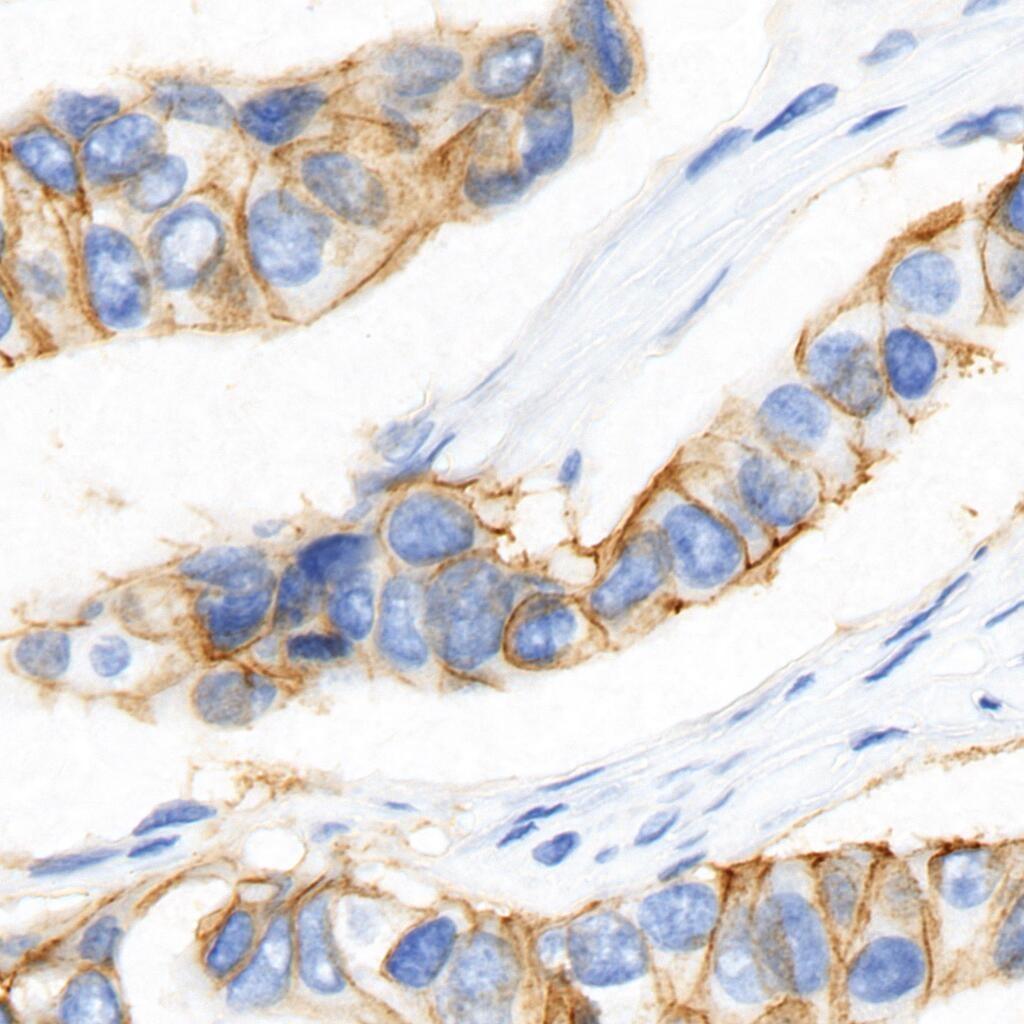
Breast cancer tissue stained for HER2.
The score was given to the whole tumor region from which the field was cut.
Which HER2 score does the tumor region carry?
The region scores 2+, a score defined as weak to moderate circumferential membrane staining in over 10% of tumor cells. The result is equivocal. One field does not decide a patient's score, which is read over all tumor cells in the specimen.